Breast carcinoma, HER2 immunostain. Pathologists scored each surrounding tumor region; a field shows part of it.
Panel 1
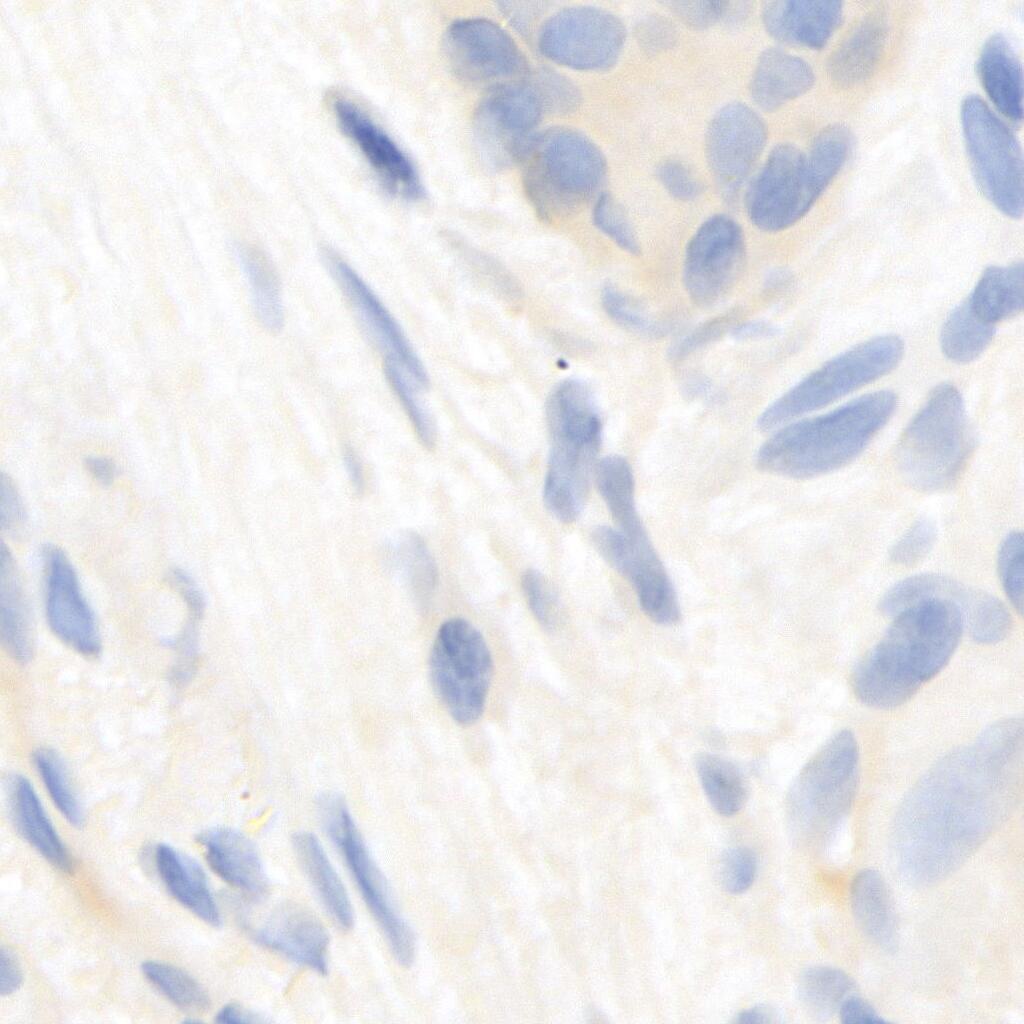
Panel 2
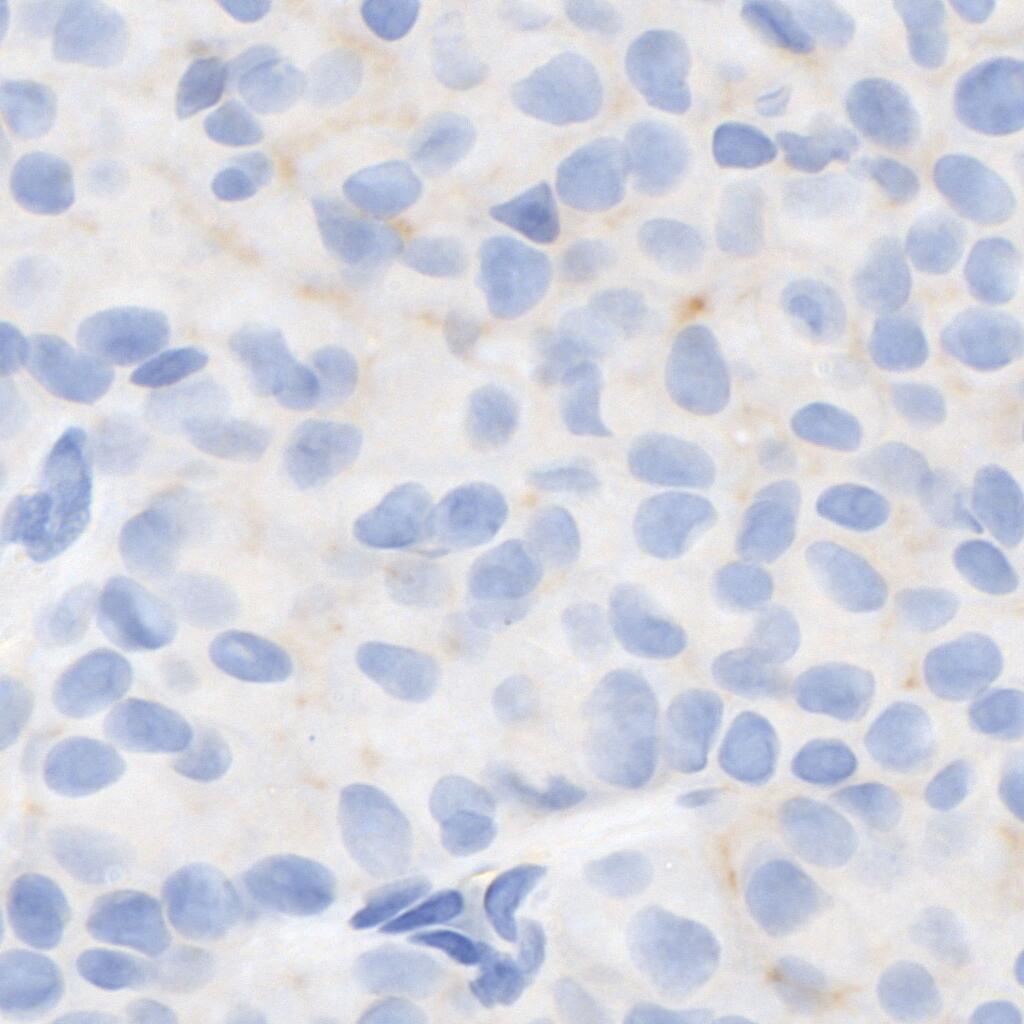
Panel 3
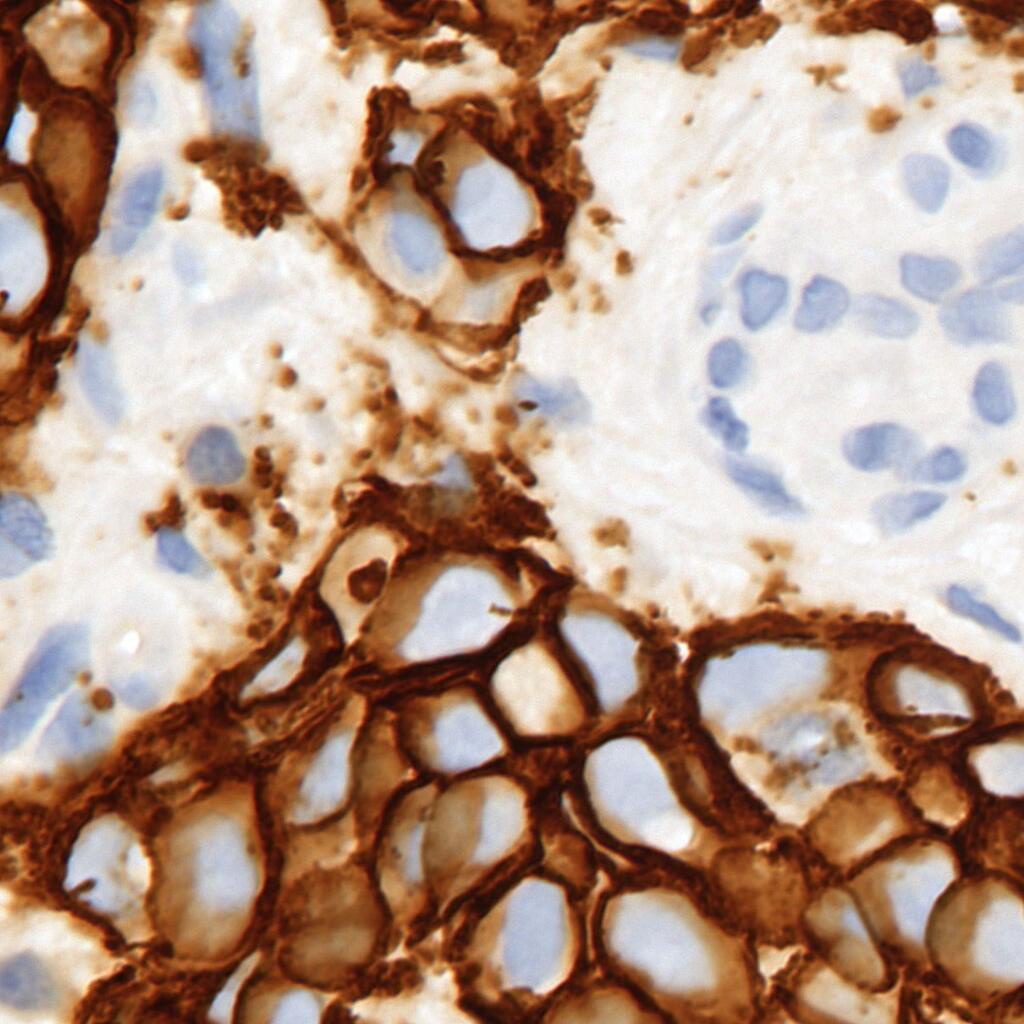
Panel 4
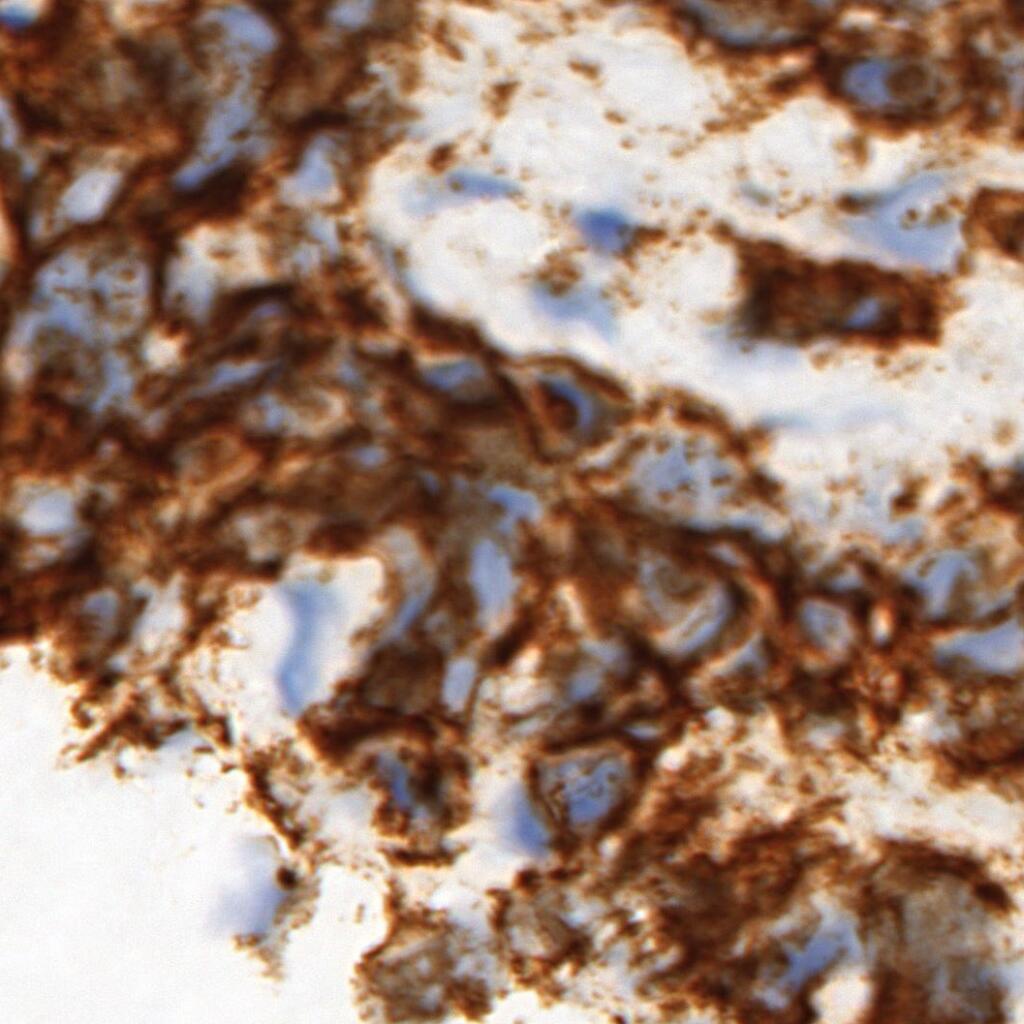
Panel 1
Region's HER2 IHC score: 0
Interpretation: negative
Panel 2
IHC score of the tumor region: 0
Interpretation: negative
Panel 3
Region's HER2 IHC score: 3+
Interpretation: positive
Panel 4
Region's HER2 IHC score: 3+
Interpretation: positive